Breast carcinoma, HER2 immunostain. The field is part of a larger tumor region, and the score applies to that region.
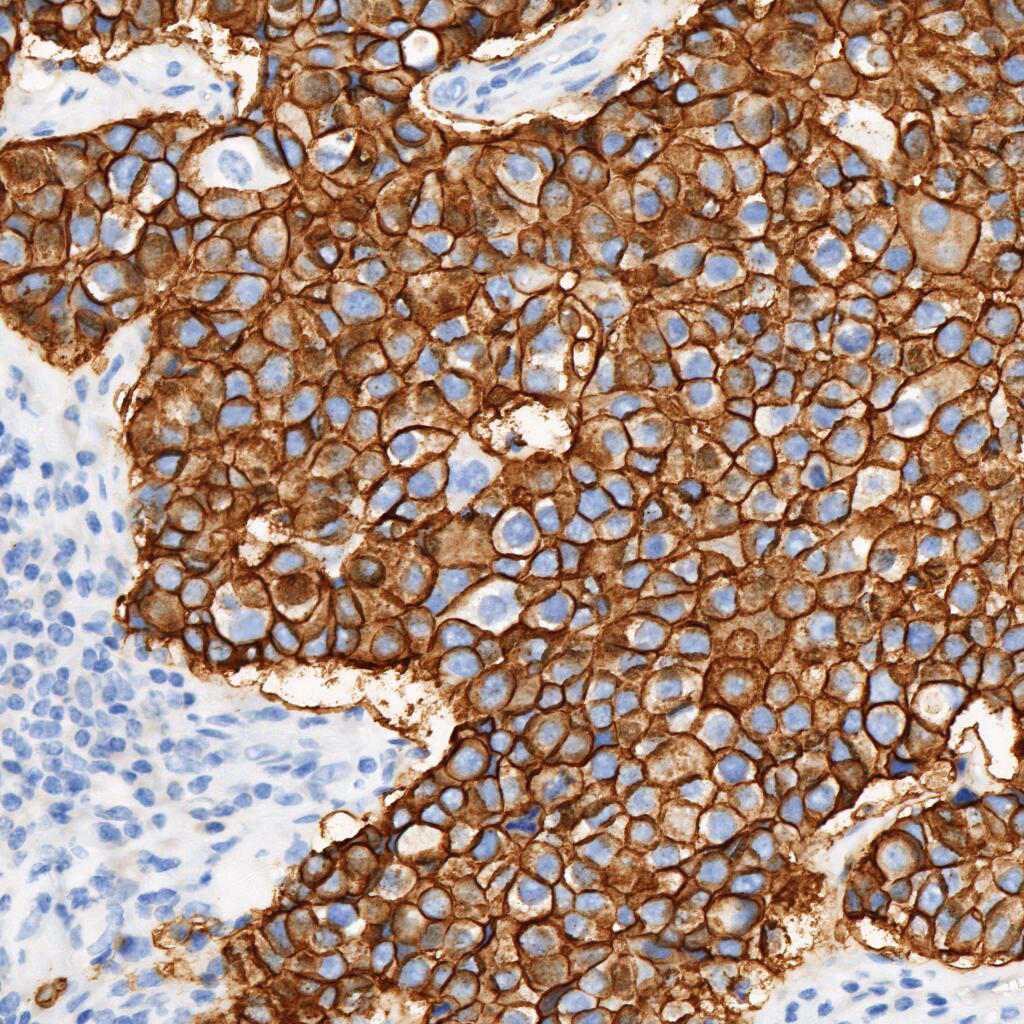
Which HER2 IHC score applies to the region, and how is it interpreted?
The region scores 3+, which is positive.